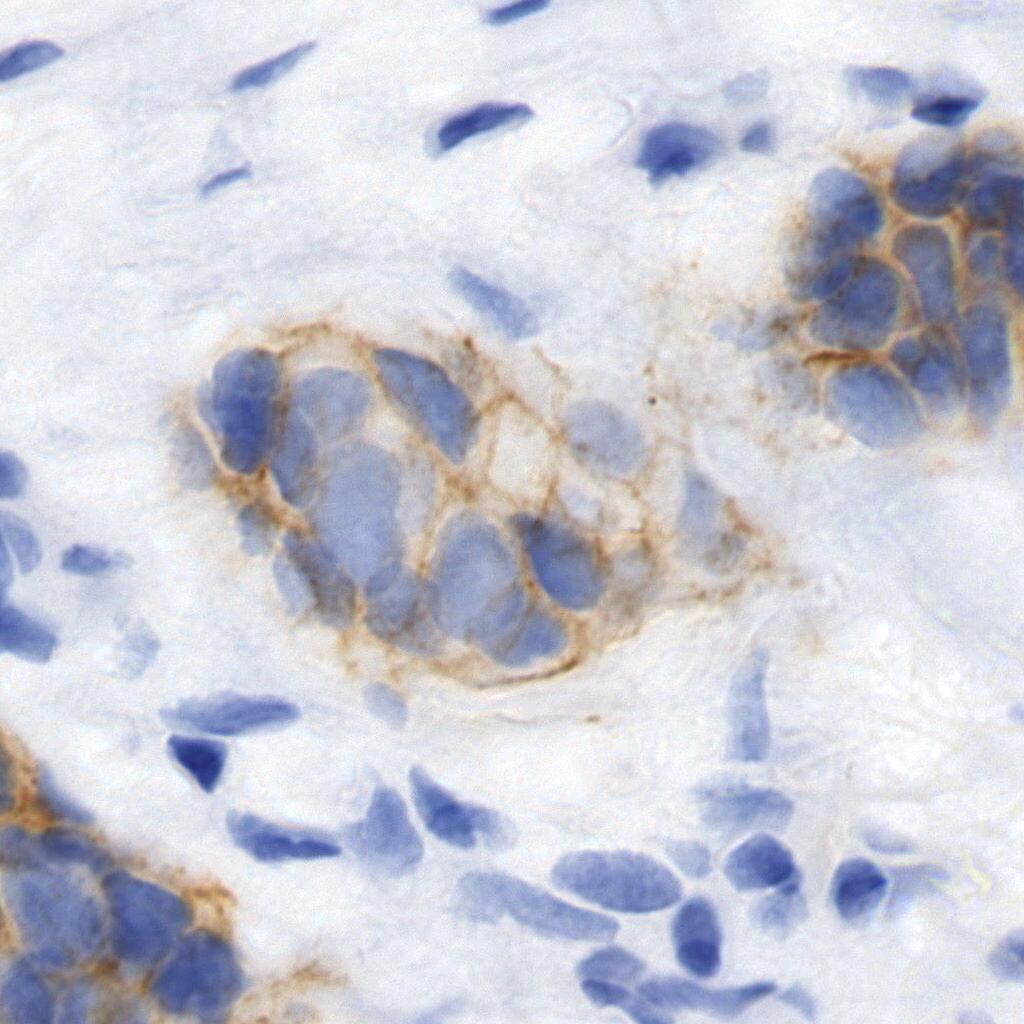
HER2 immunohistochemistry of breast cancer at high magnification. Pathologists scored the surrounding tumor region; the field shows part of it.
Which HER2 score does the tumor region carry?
The region is negative for HER2 by immunohistochemistry (score 1+).